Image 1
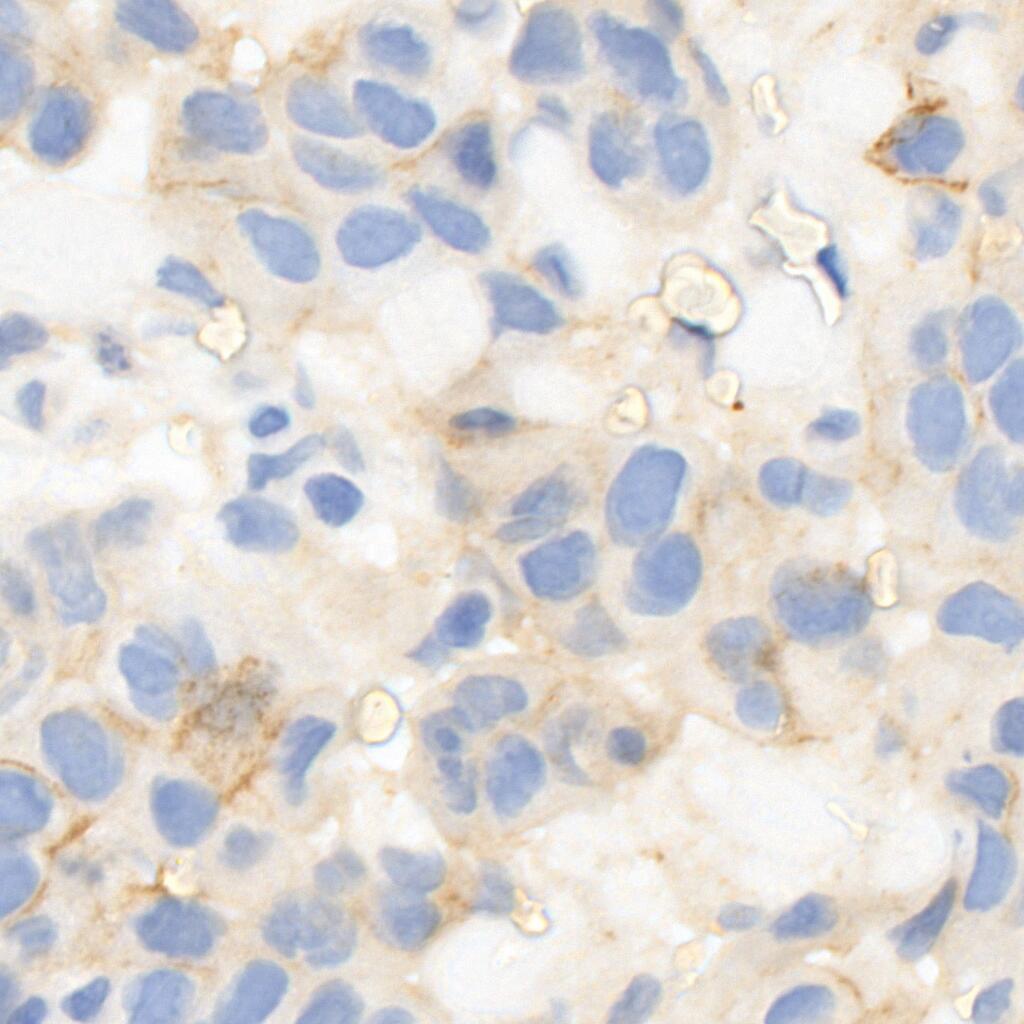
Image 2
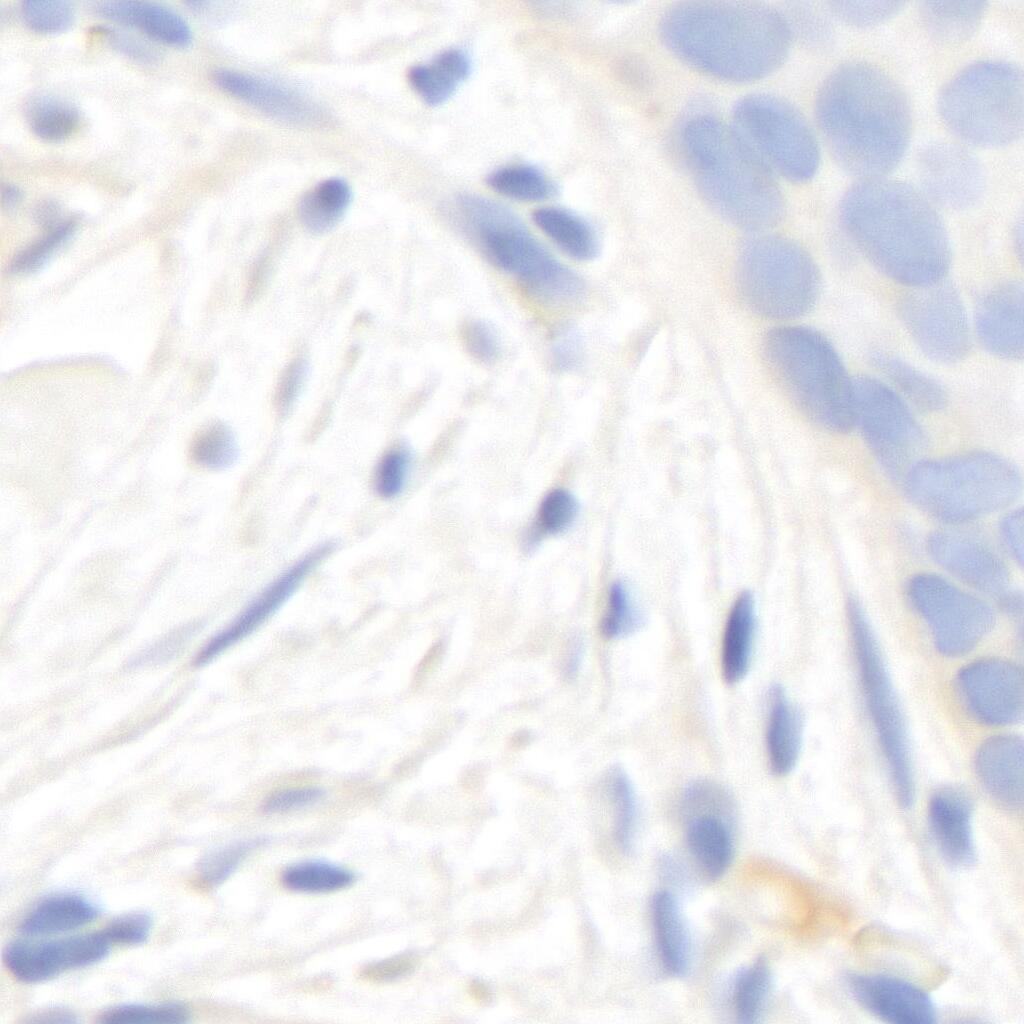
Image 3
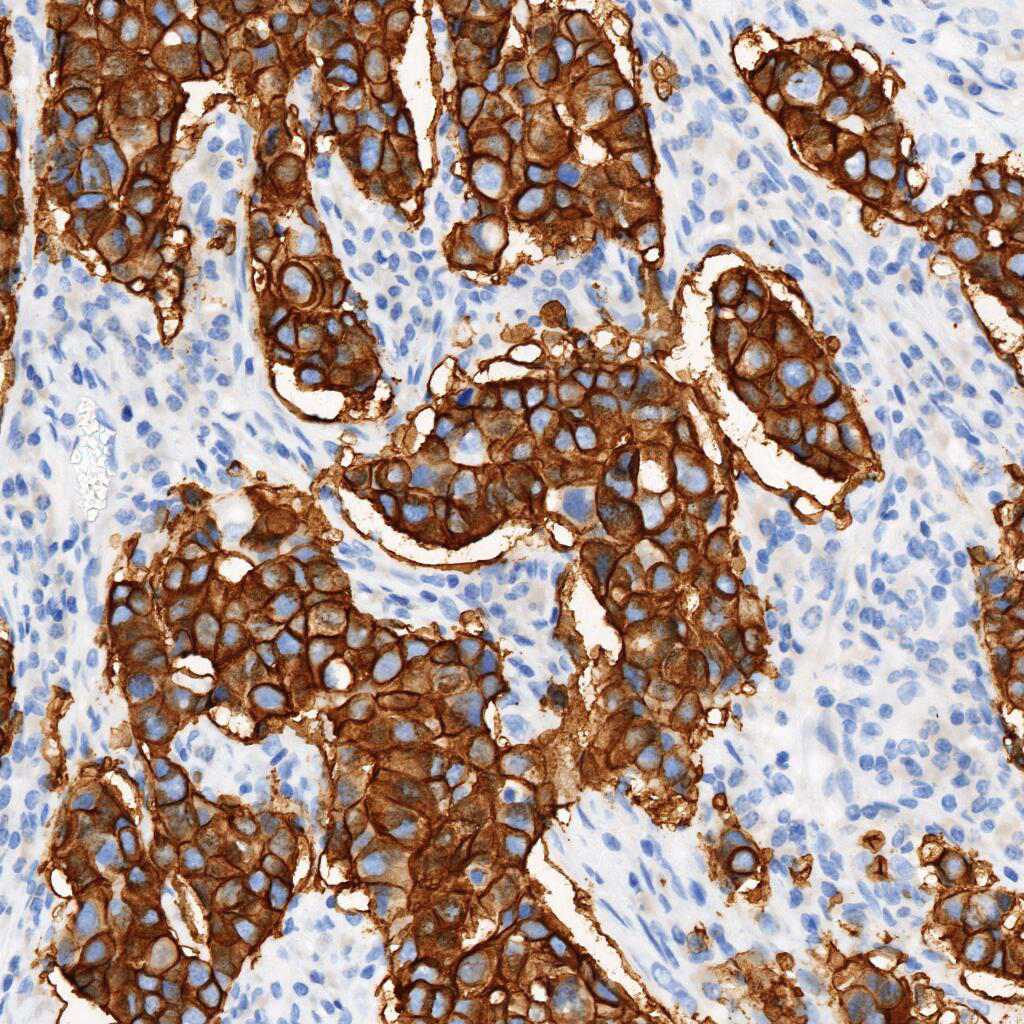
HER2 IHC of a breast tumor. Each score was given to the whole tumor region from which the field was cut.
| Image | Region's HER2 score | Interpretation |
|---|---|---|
| 1 | 1+ | negative |
| 2 | 0 | negative |
| 3 | 3+ | positive |